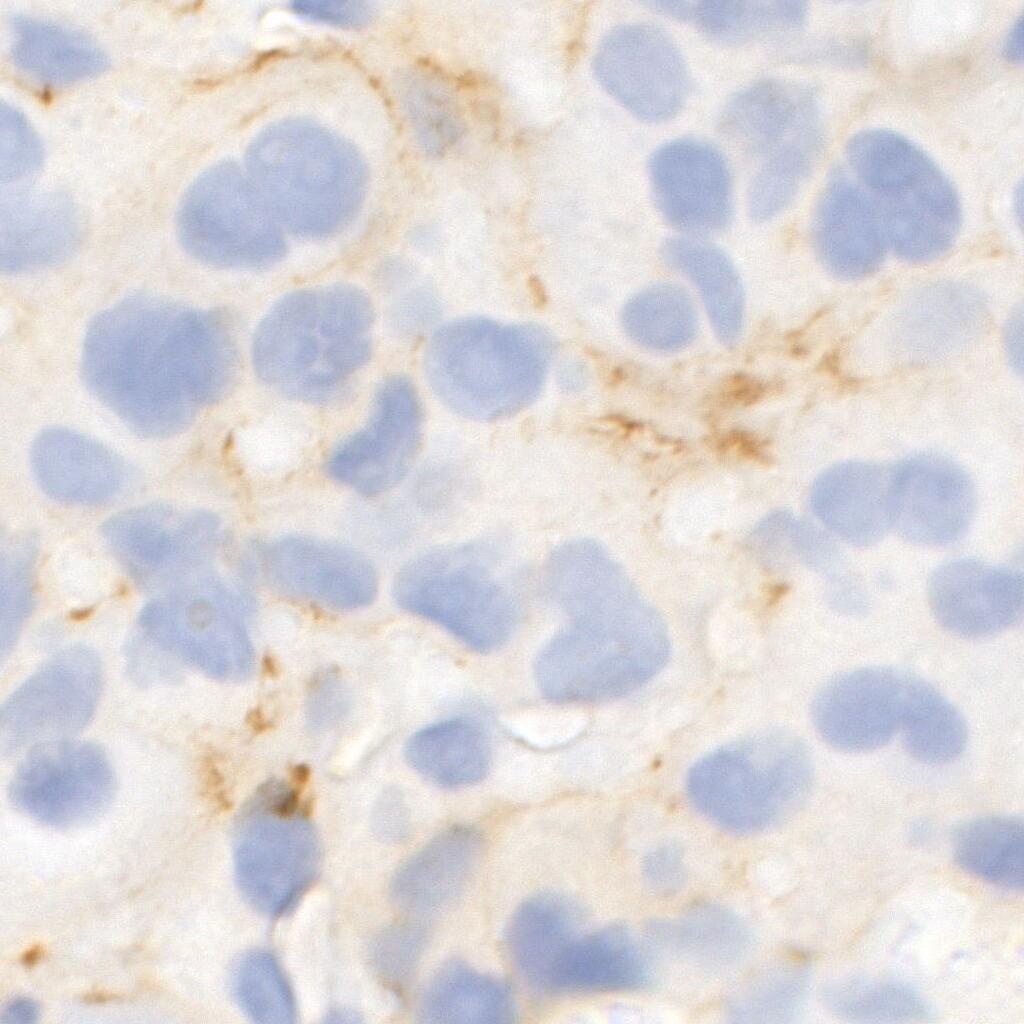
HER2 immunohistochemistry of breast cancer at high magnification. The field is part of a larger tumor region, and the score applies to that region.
HER2 score of the region: 1+
Interpretation: negative